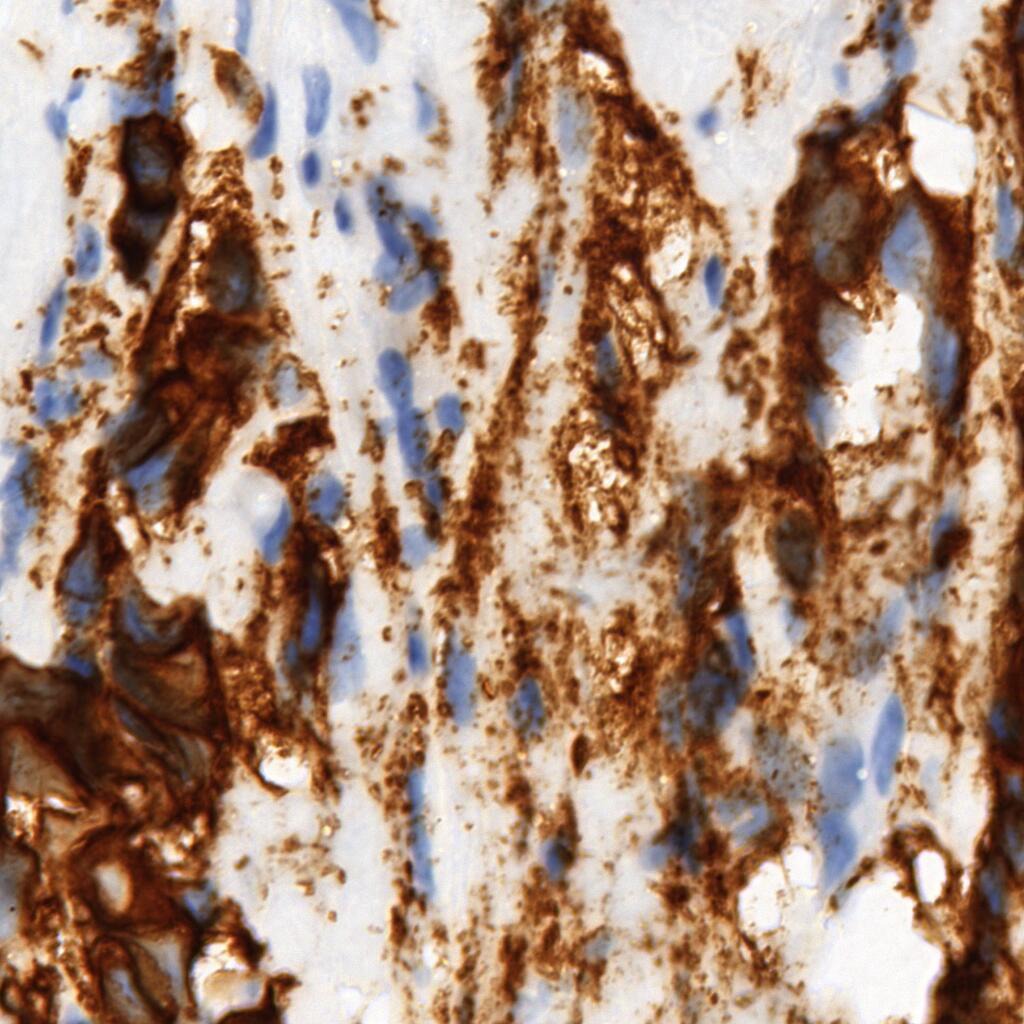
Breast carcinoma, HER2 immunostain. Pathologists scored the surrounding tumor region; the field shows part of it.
IHC score of the tumor region: 3+
Interpretation: positive